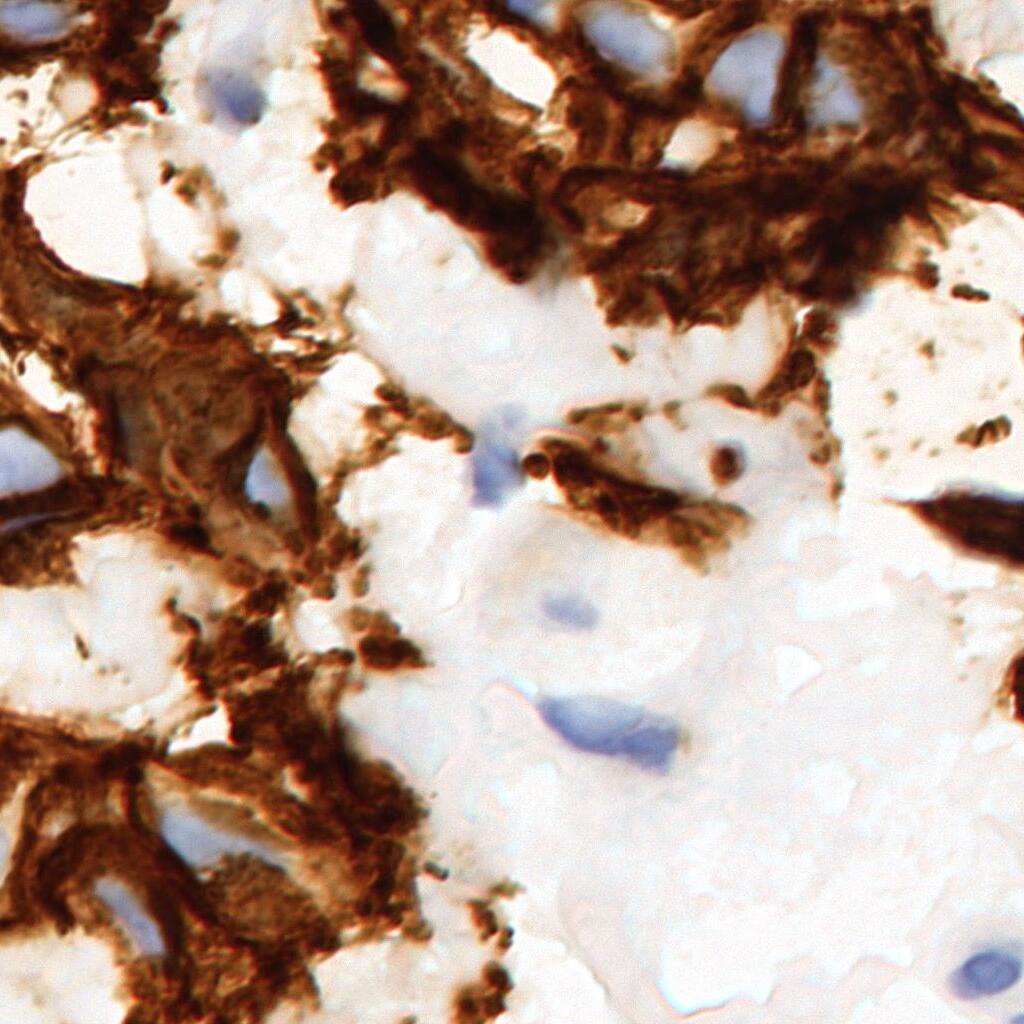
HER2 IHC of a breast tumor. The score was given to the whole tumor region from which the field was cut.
HER2 score of the region: 3+
Interpretation: positive